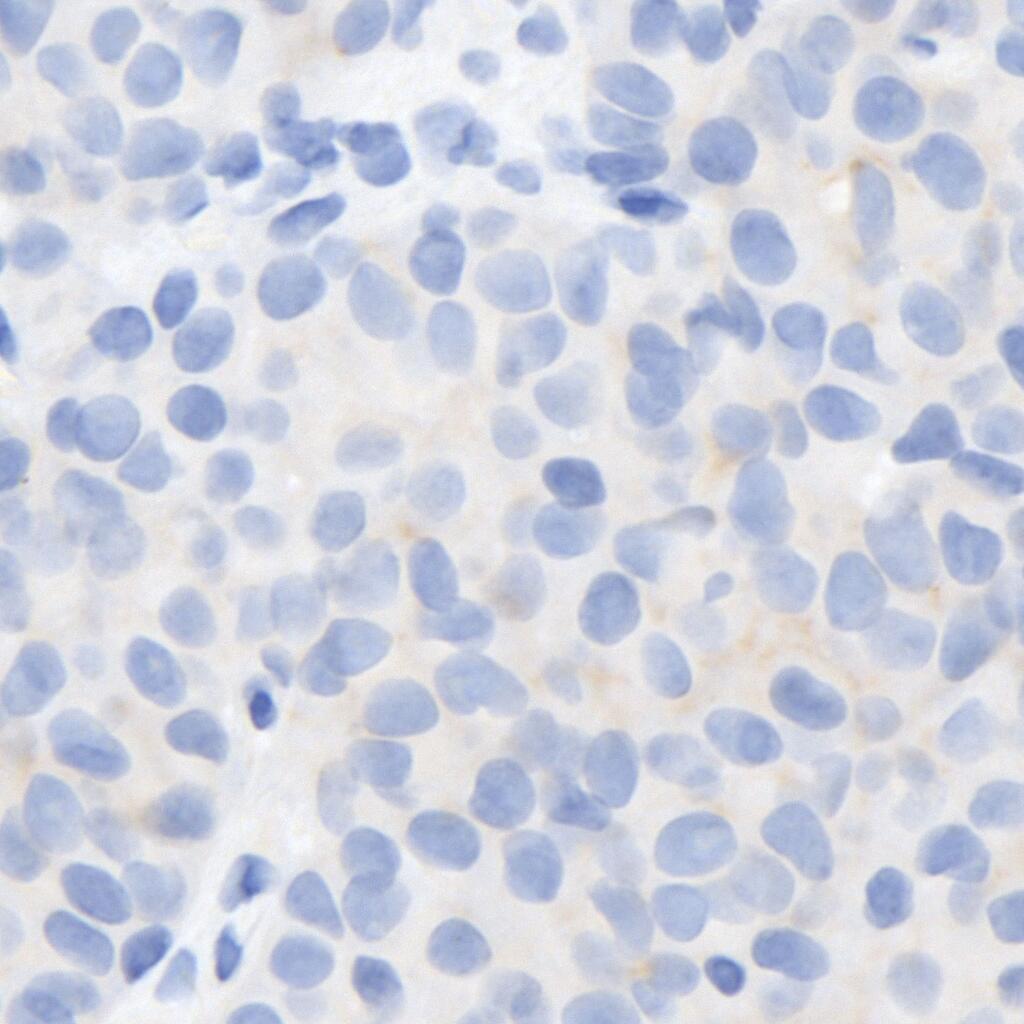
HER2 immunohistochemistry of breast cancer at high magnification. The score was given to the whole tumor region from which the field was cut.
HER2 score of the region: 0
Interpretation: negative